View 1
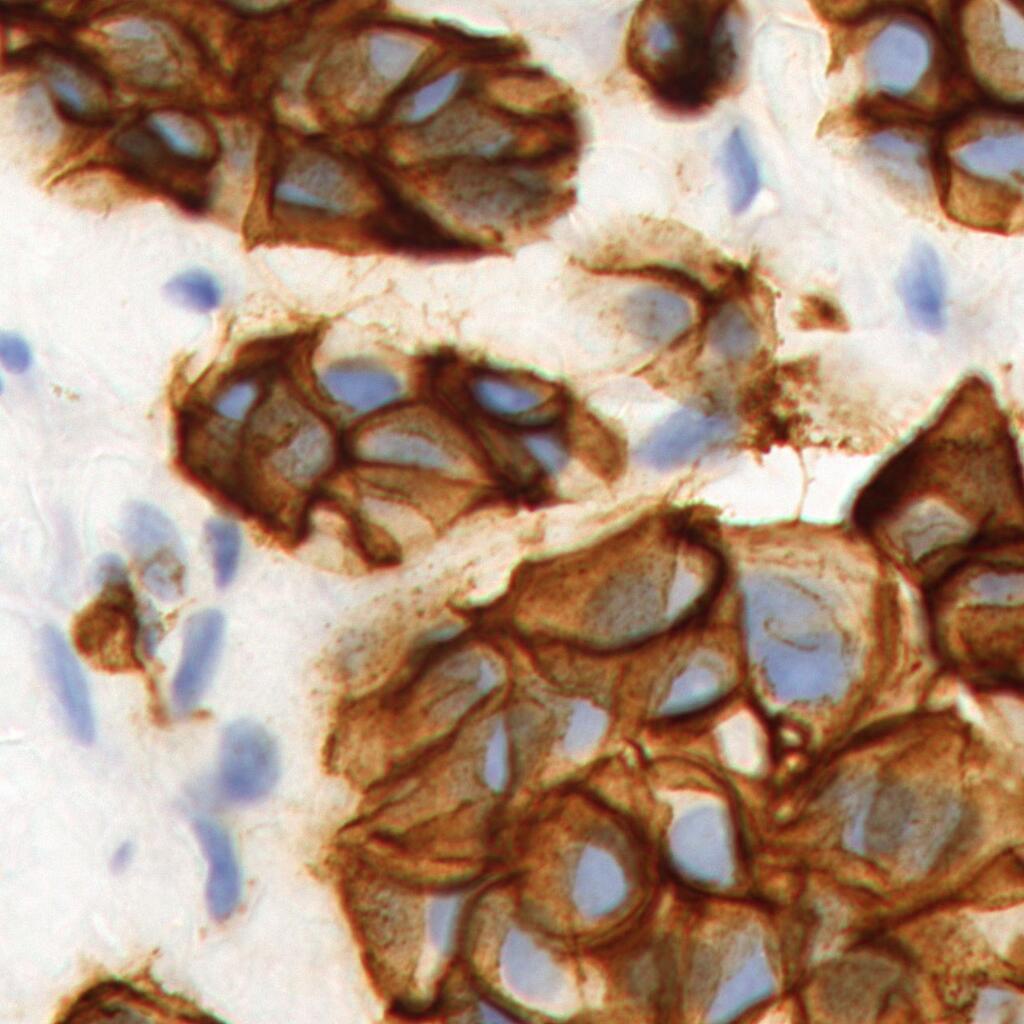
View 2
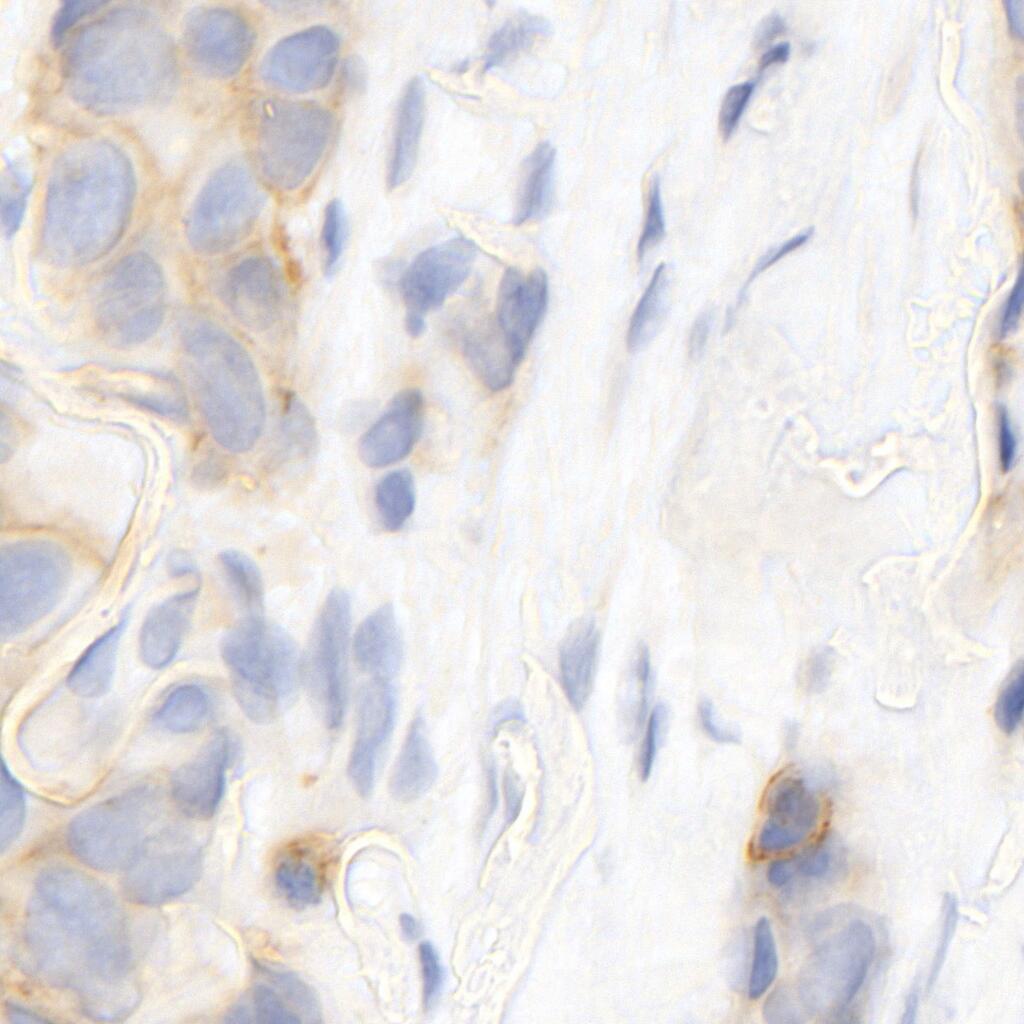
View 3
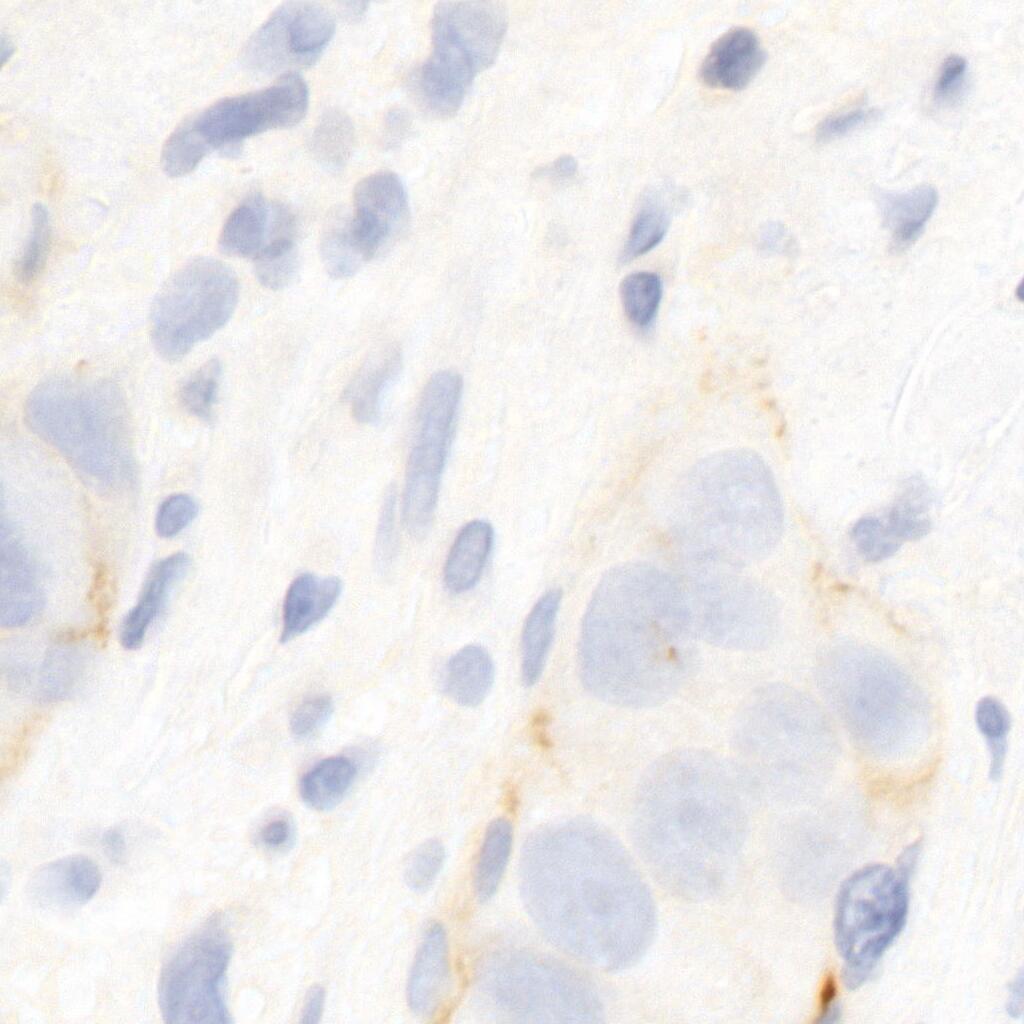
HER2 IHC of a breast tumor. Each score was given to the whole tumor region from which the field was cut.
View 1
{"region_her2_score": "3+", "interpretation": "positive"}
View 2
{"region_her2_score": "1+", "interpretation": "negative"}
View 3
{"region_her2_score": "1+", "interpretation": "negative"}